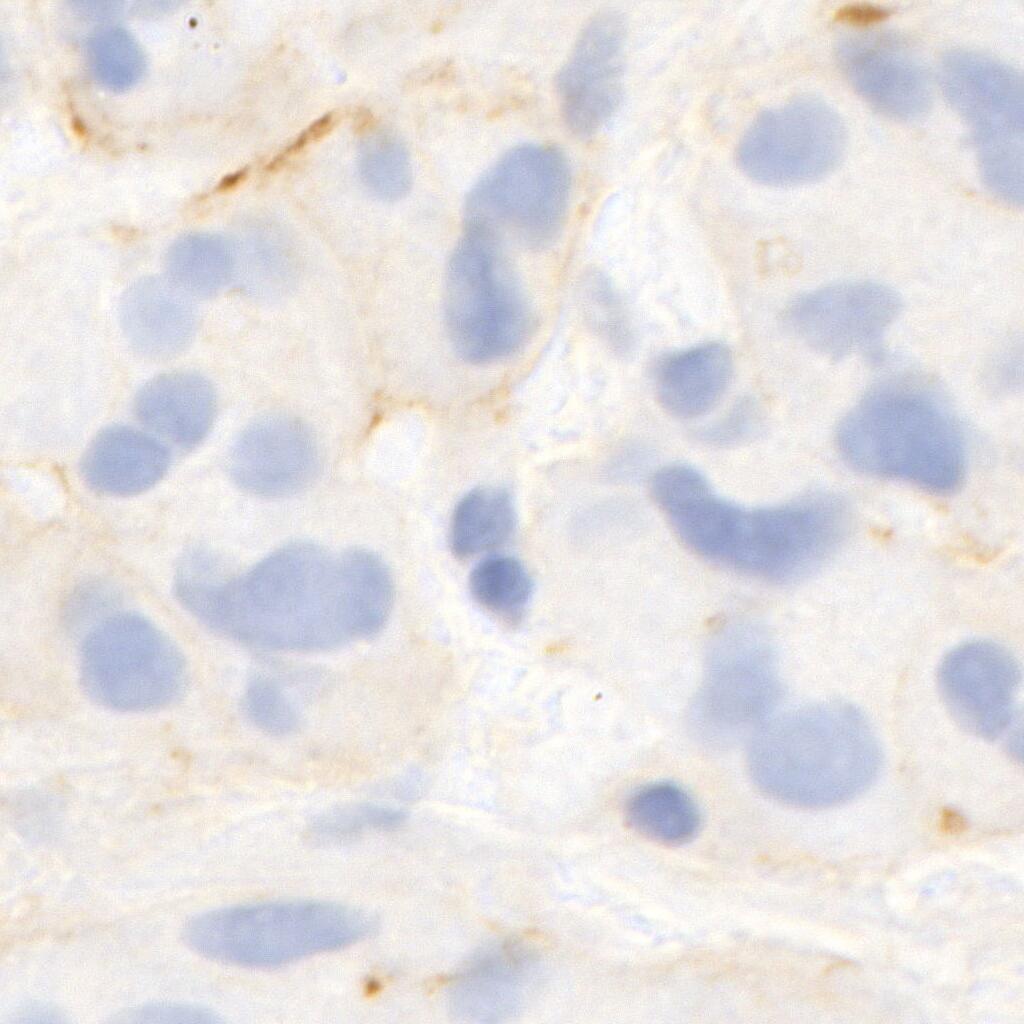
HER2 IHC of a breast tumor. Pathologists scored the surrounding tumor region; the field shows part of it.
HER2 score of the region: 1+ (negative).